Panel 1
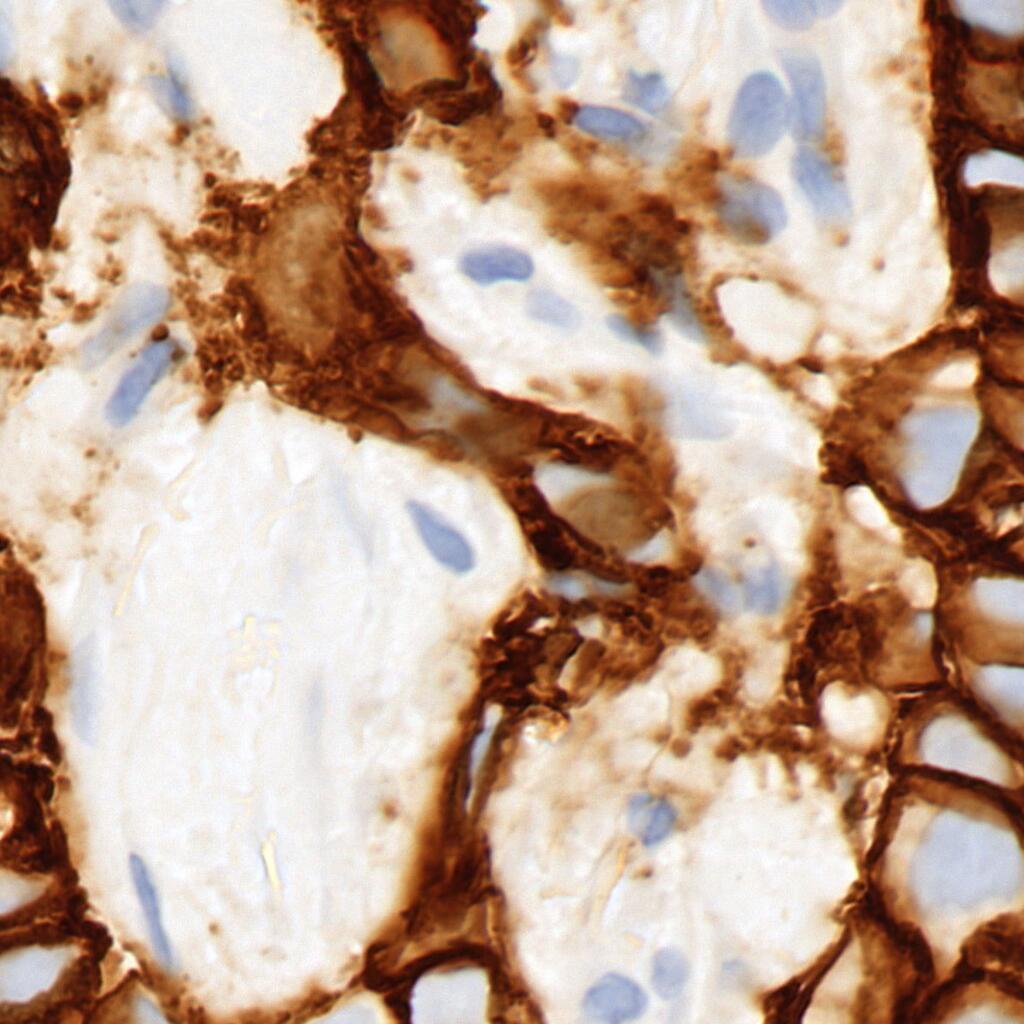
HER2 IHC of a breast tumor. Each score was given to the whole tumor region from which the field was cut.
IHC score of the tumor region: 3+, positive. This score means intense, complete circumferential membrane staining in over 10% of tumor cells.
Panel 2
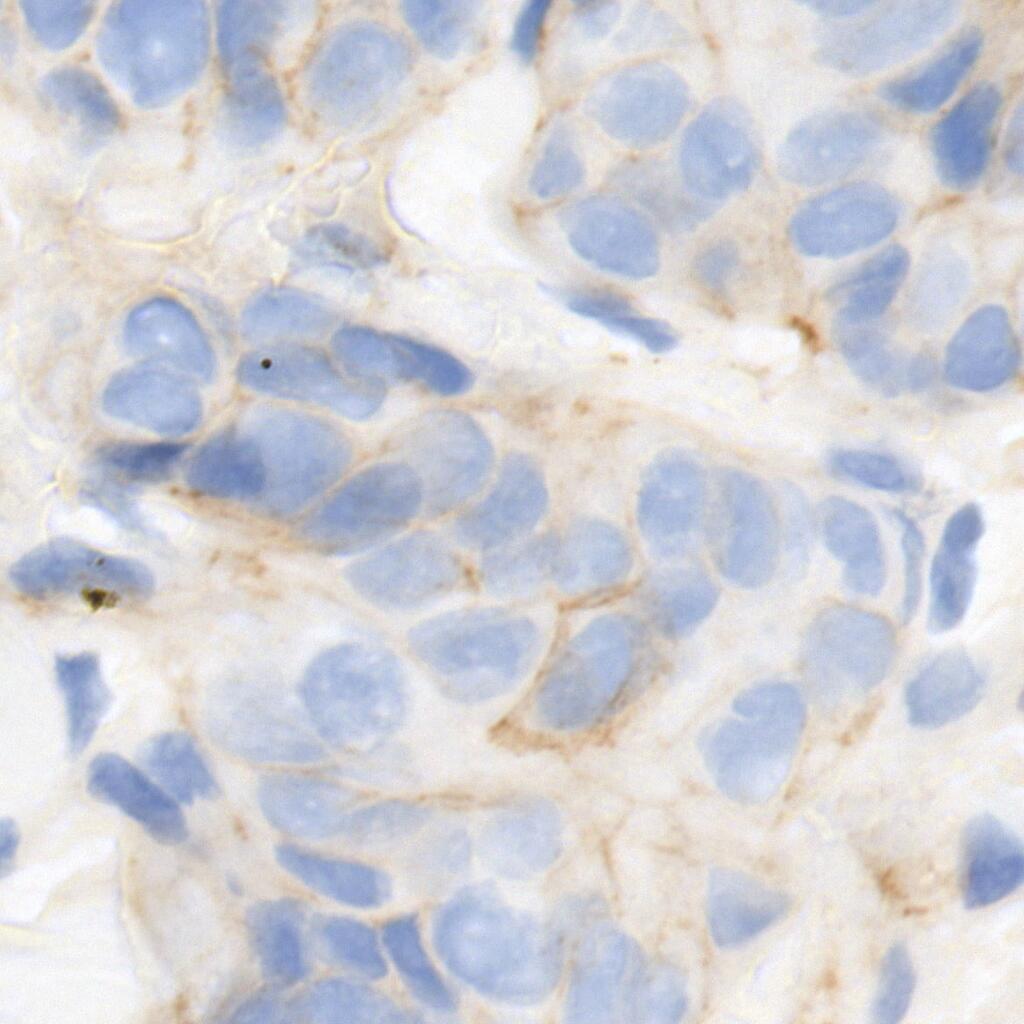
The region scores 1+, which is negative.